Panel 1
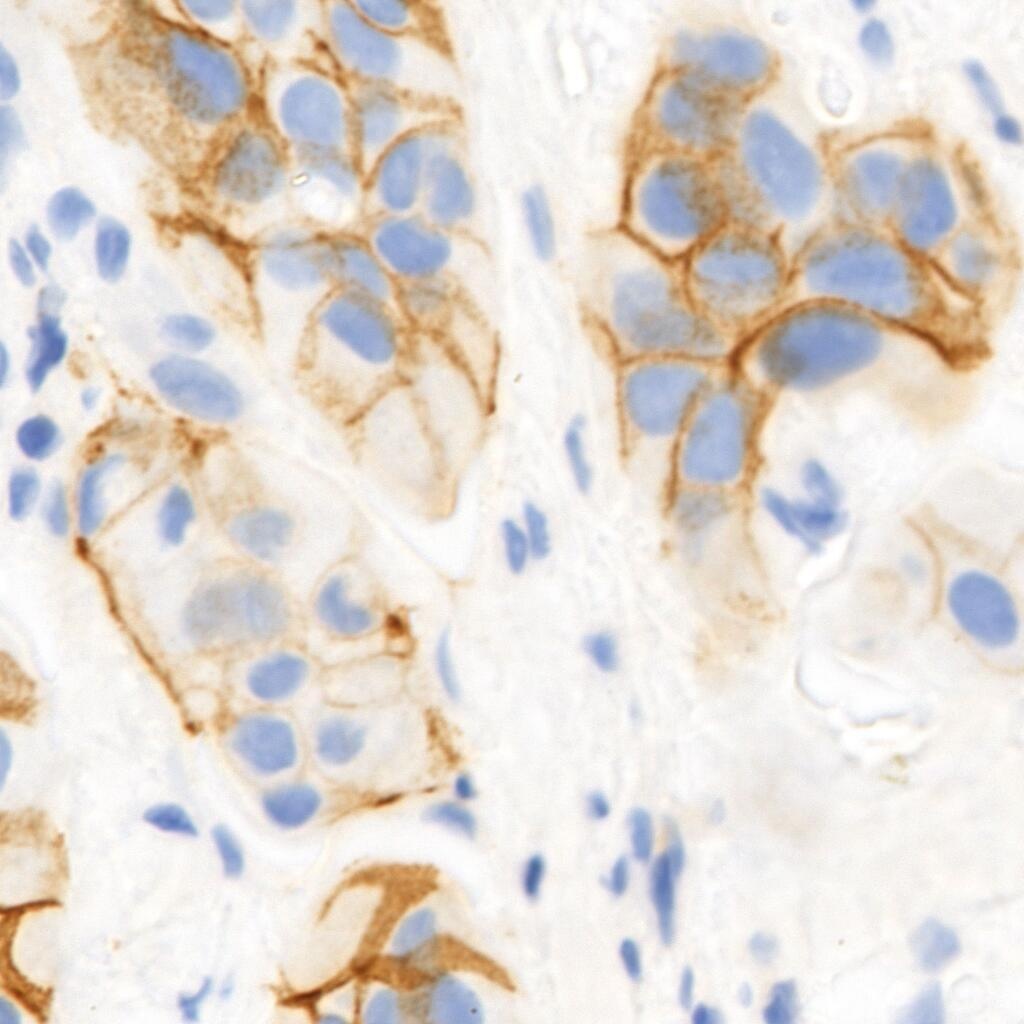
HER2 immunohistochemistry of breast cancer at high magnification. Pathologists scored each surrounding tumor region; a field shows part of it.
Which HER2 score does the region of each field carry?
The region scores 2+, which is equivocal.
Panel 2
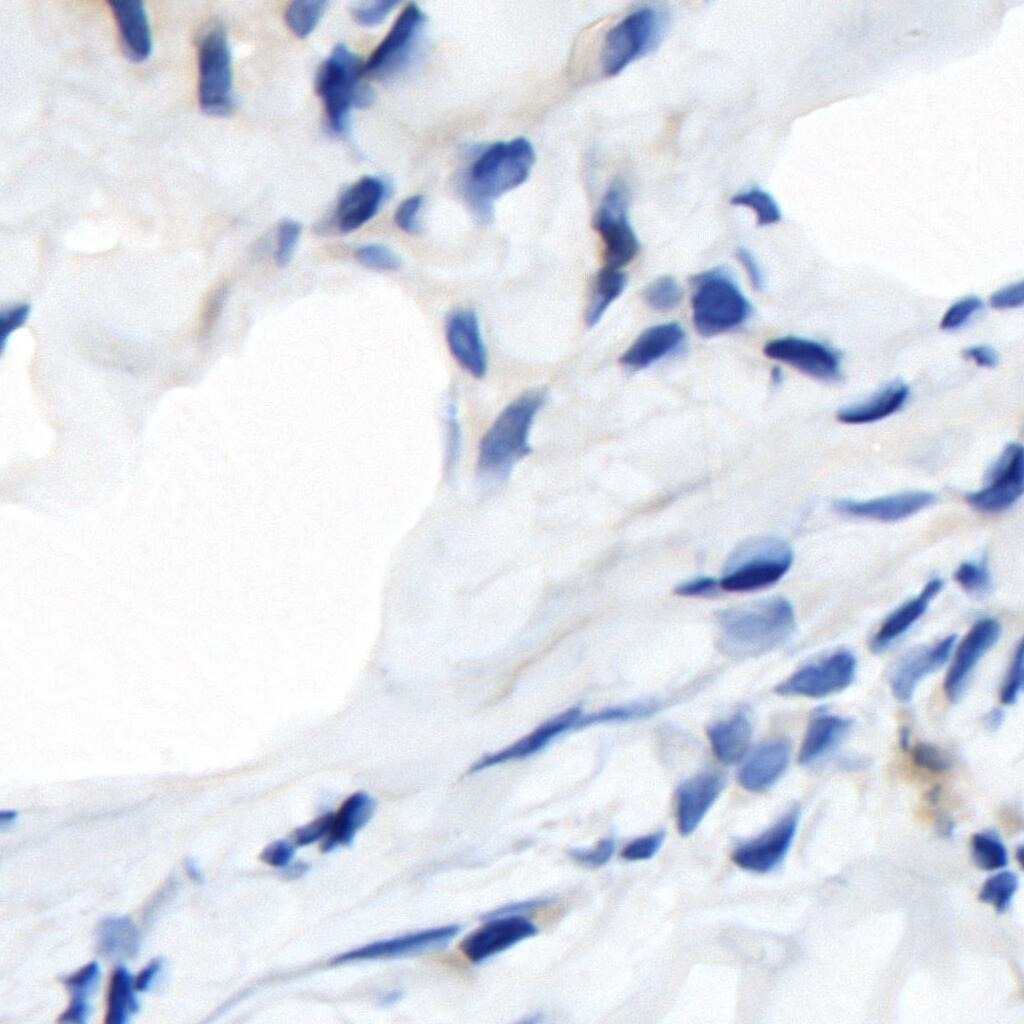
The region is negative for HER2 by immunohistochemistry (score 0).
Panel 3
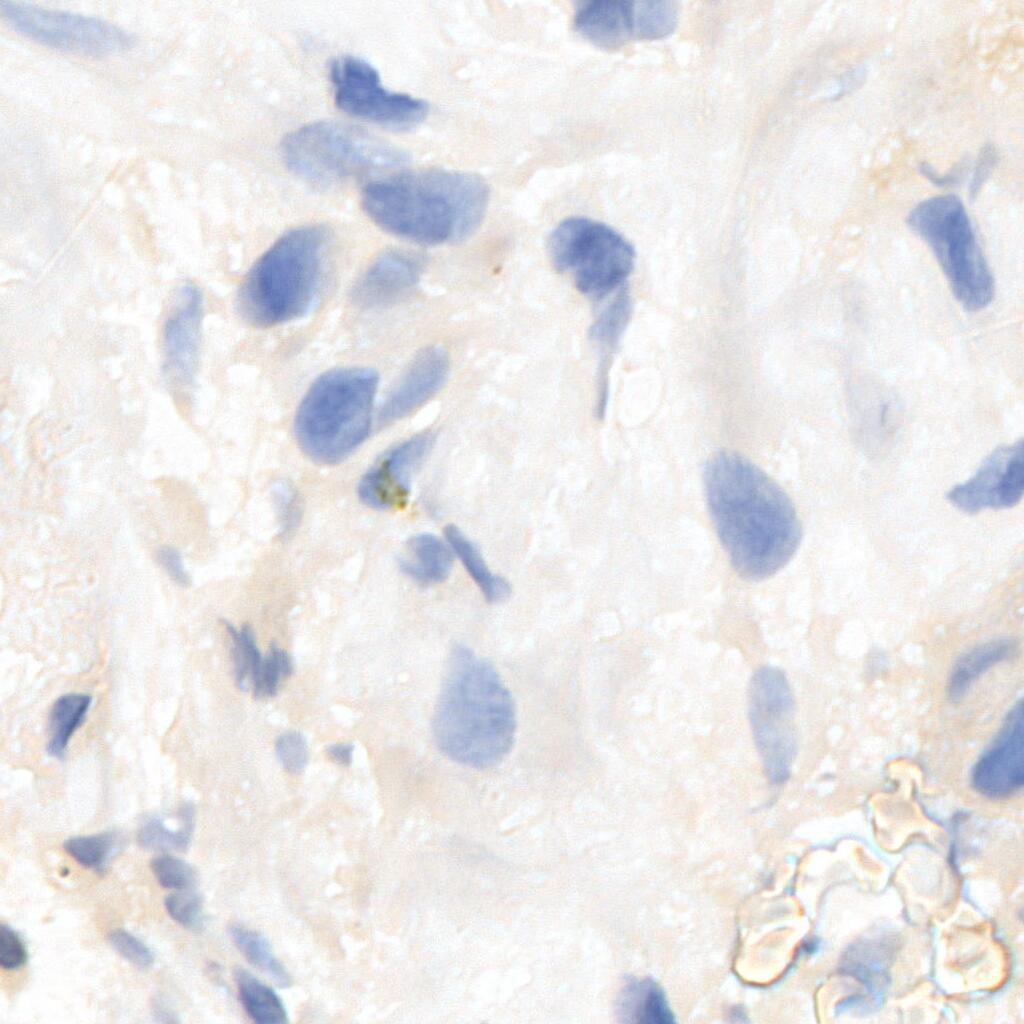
The region is negative for HER2 by immunohistochemistry (score 0).